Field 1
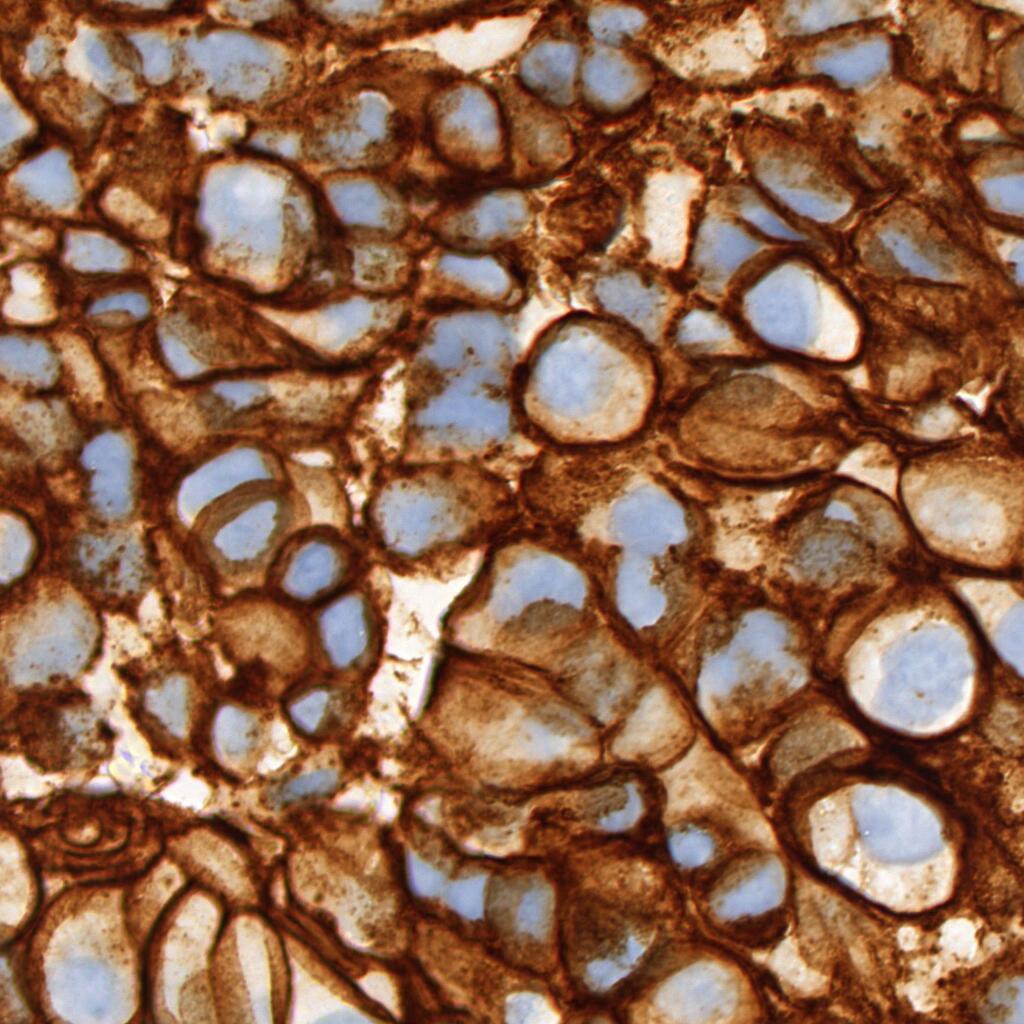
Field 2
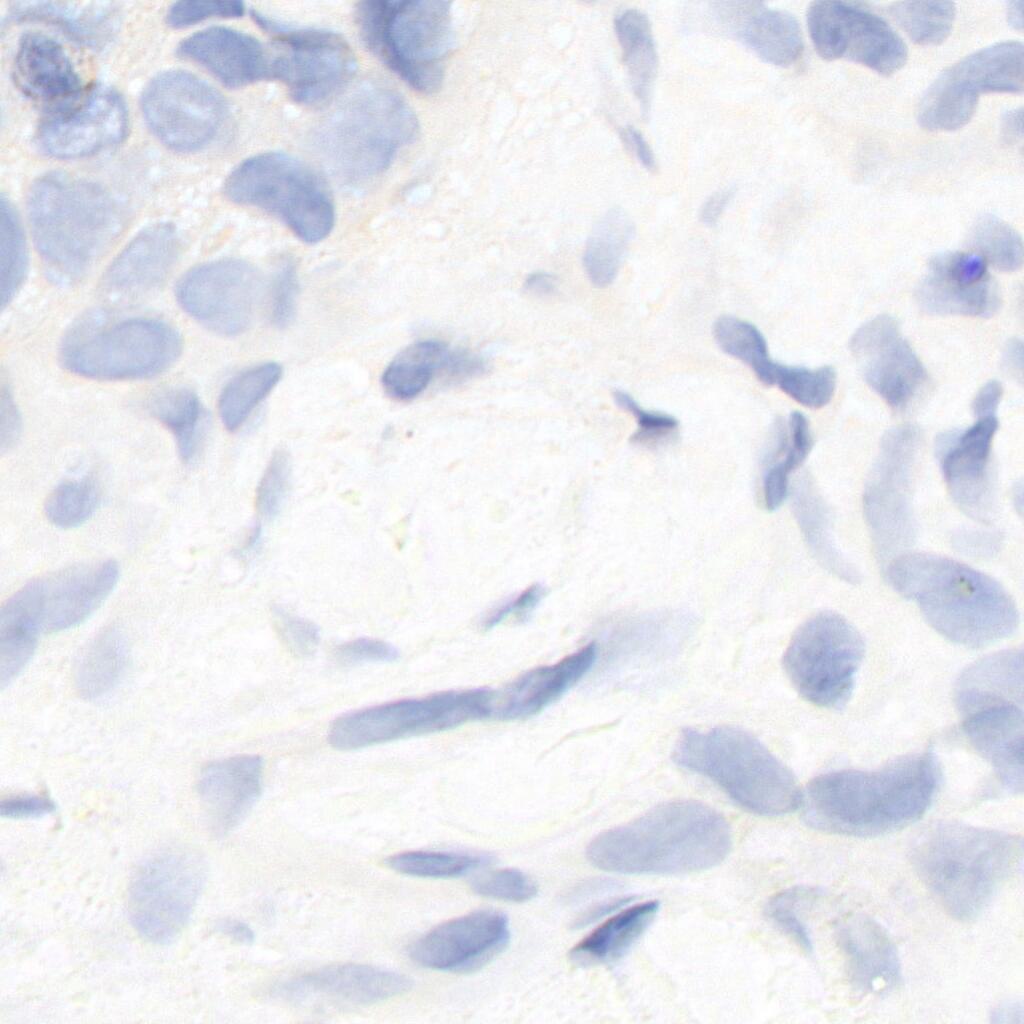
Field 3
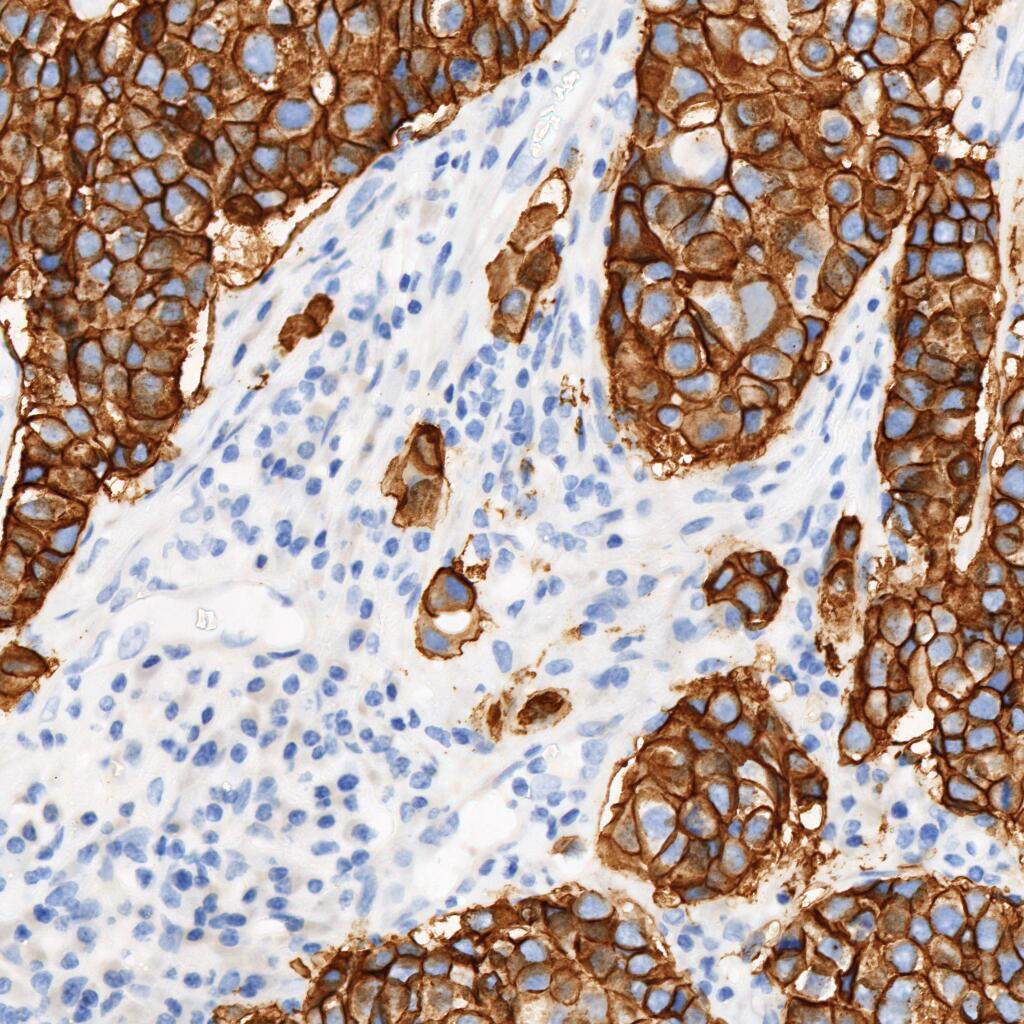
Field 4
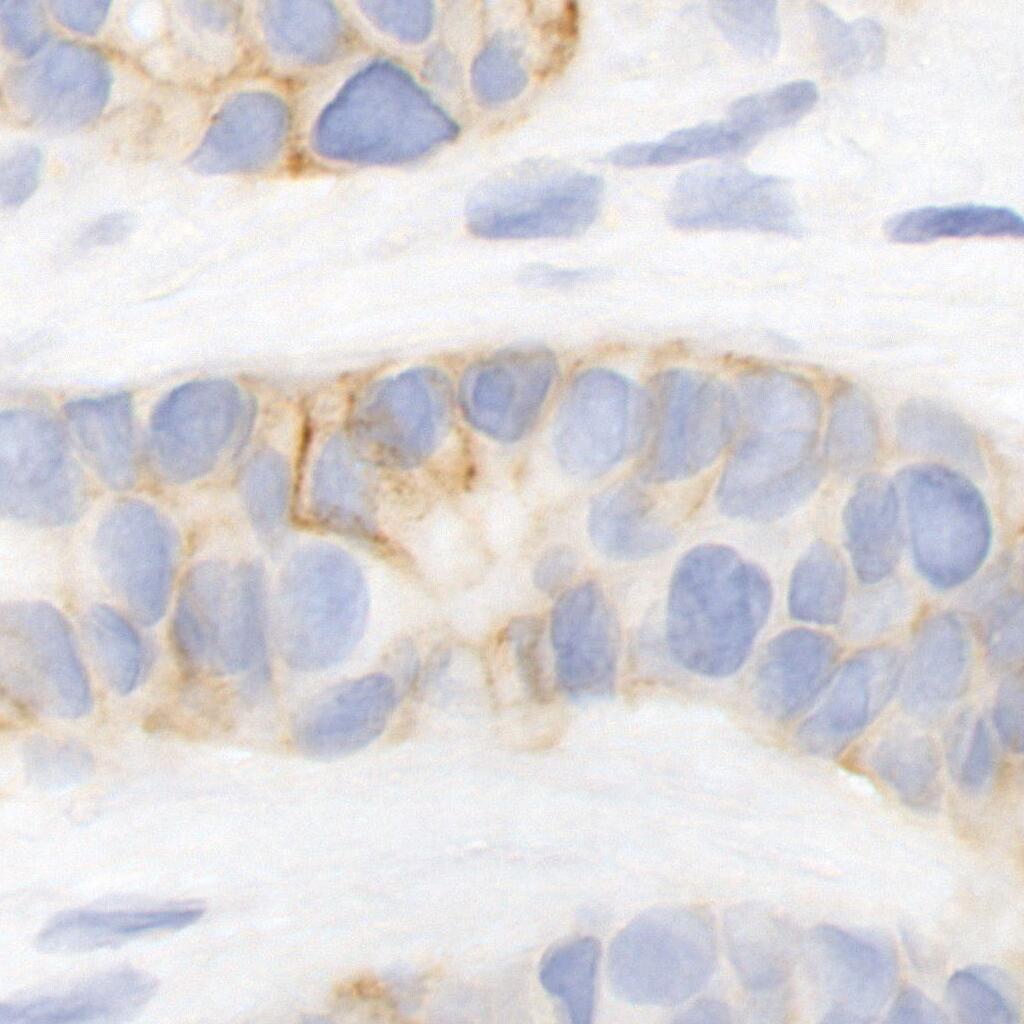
HER2 IHC of a breast tumor.
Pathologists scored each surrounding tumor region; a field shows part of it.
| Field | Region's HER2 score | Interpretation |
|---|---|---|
| 1 | 3+ | positive |
| 2 | 0 | negative |
| 3 | 3+ | positive |
| 4 | 1+ | negative |